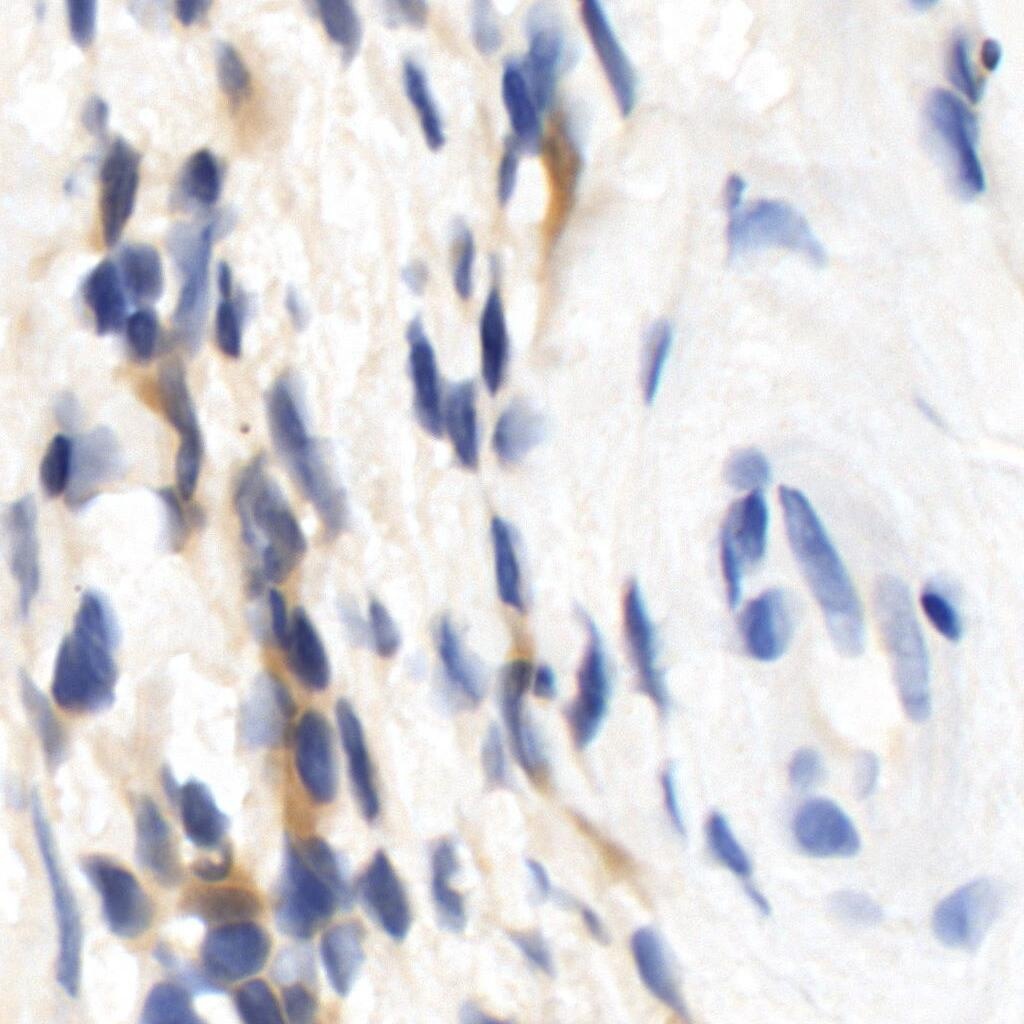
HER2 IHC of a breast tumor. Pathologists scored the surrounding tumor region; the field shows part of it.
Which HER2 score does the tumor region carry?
Region's HER2 IHC score: 0, negative.